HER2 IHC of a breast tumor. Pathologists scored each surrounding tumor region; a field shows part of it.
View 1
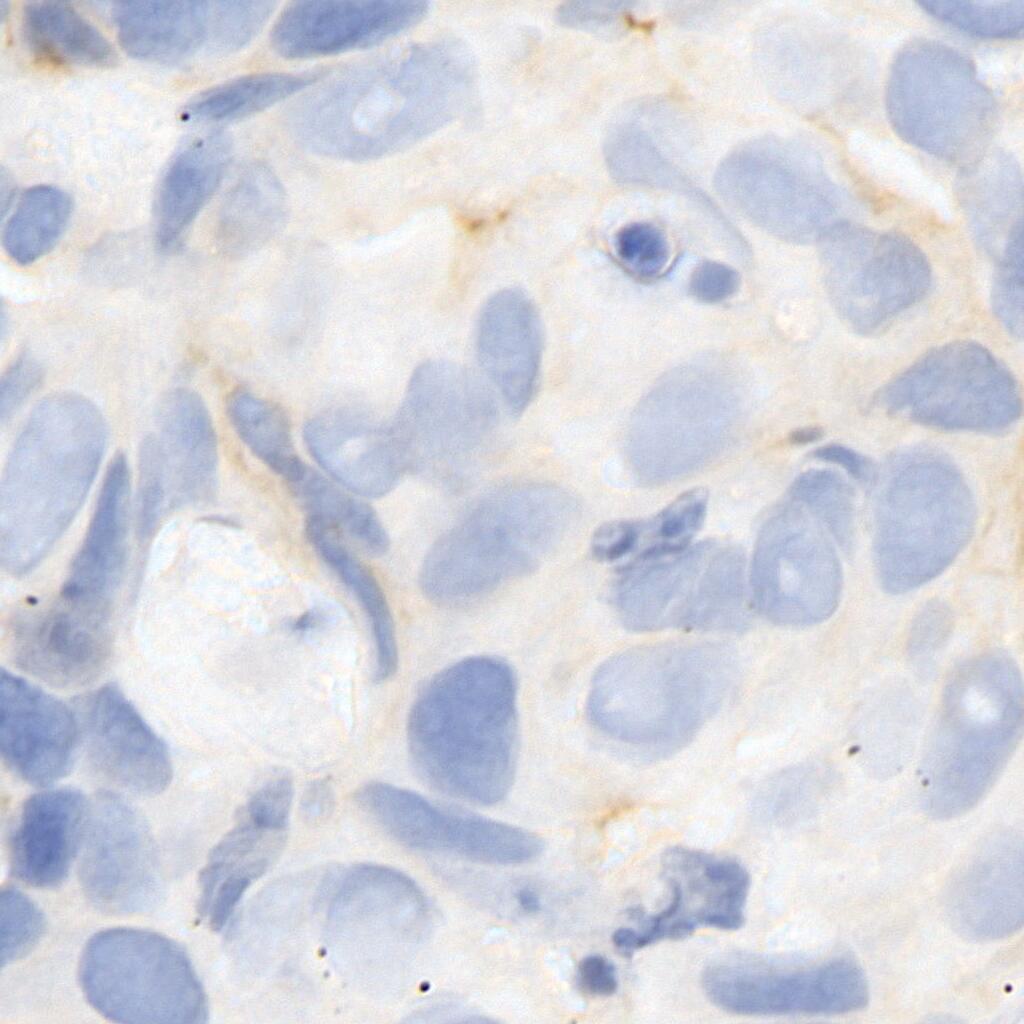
Region's HER2 IHC score: 0
Interpretation: negative
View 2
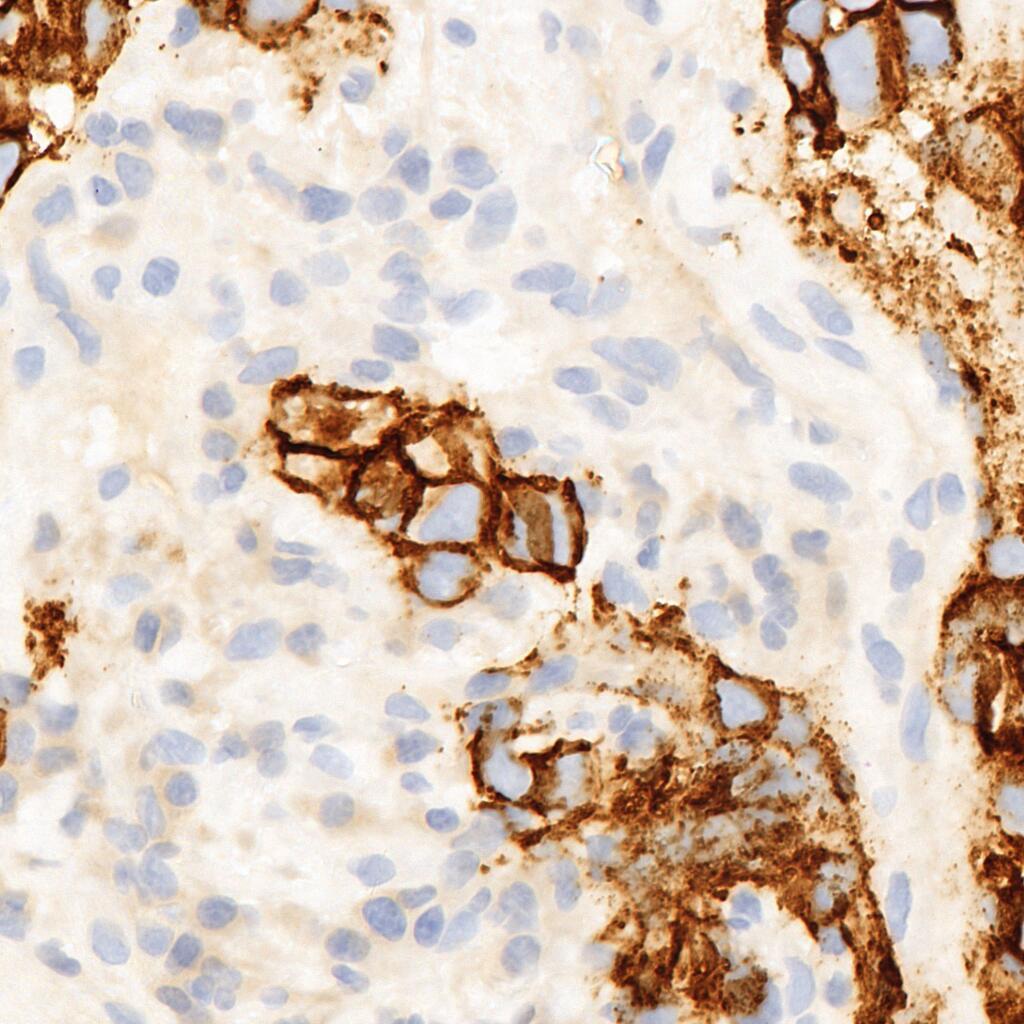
Region's HER2 IHC score: 3+
Interpretation: positive